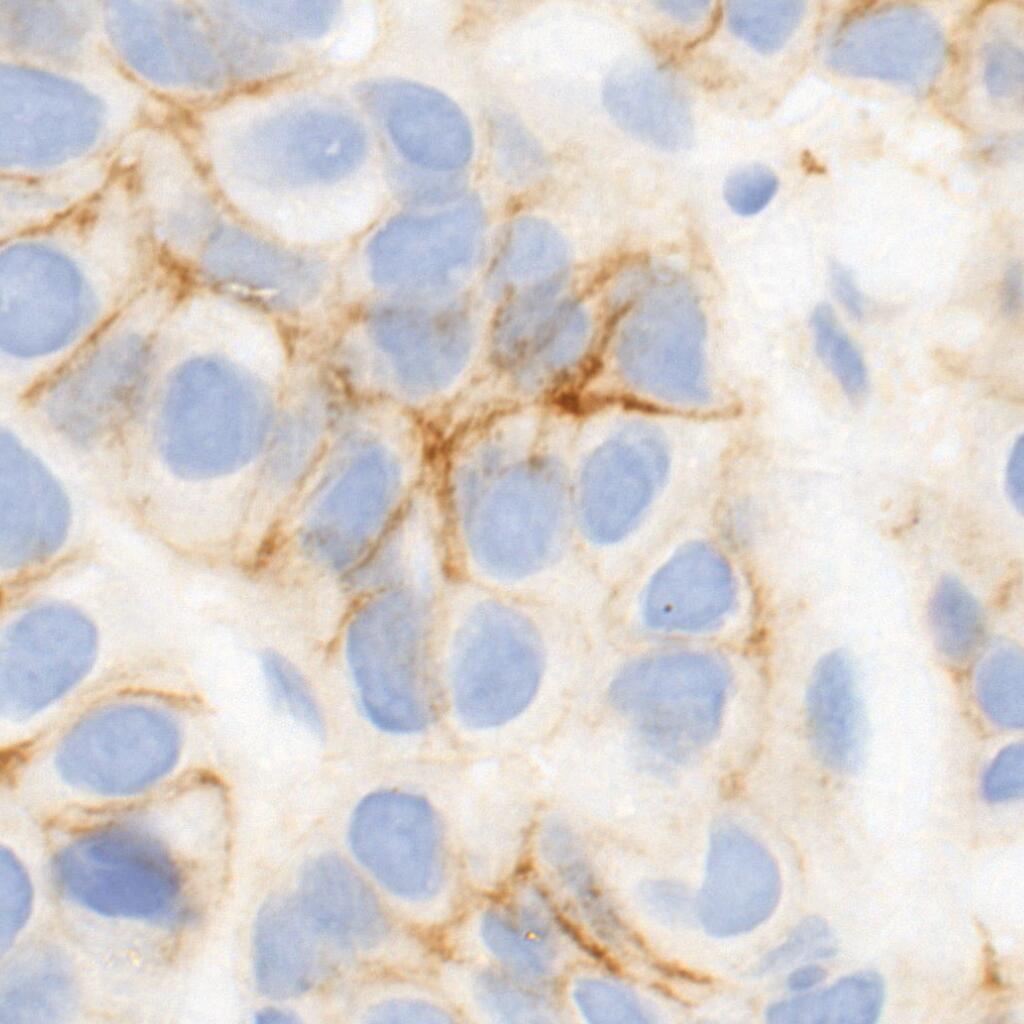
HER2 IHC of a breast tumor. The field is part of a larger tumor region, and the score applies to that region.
IHC score of the tumor region: 1+ (negative).